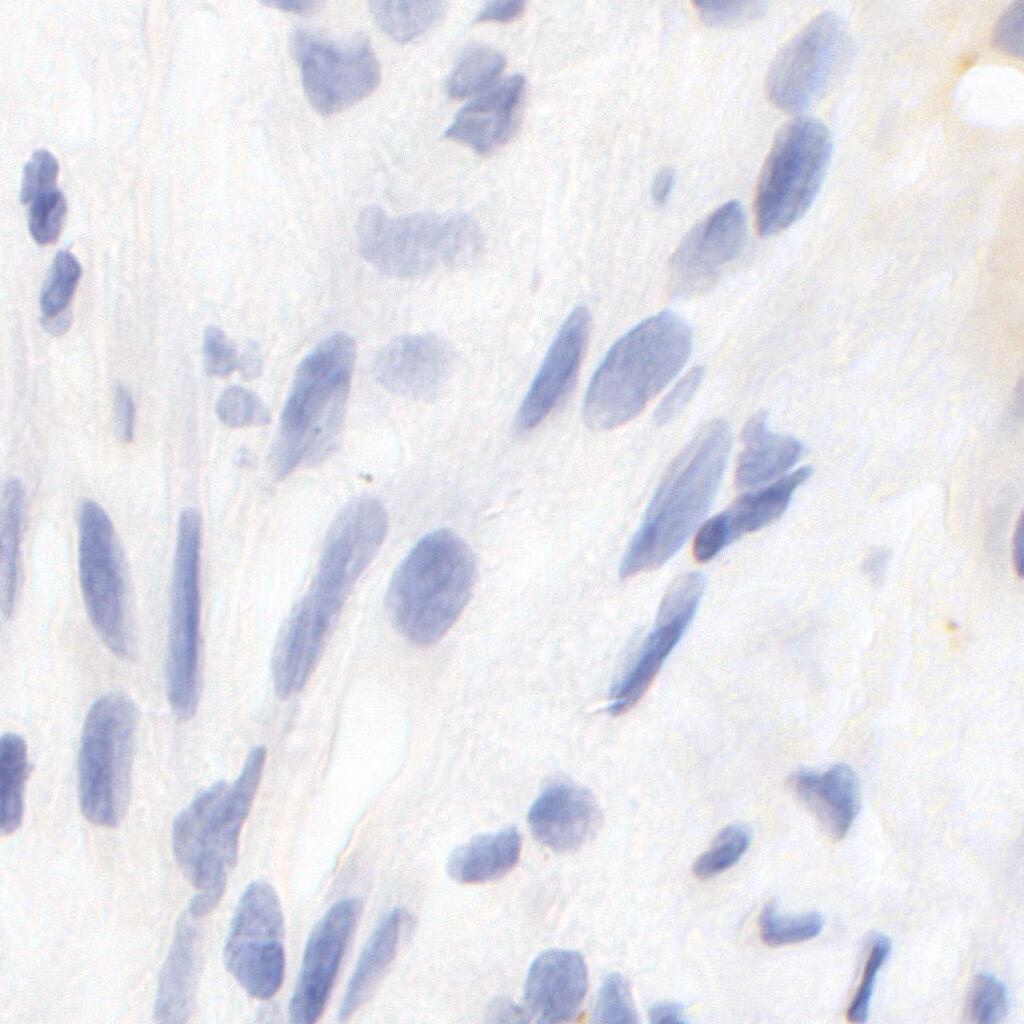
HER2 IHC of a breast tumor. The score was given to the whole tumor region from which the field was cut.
IHC score of the tumor region: 0 (negative).